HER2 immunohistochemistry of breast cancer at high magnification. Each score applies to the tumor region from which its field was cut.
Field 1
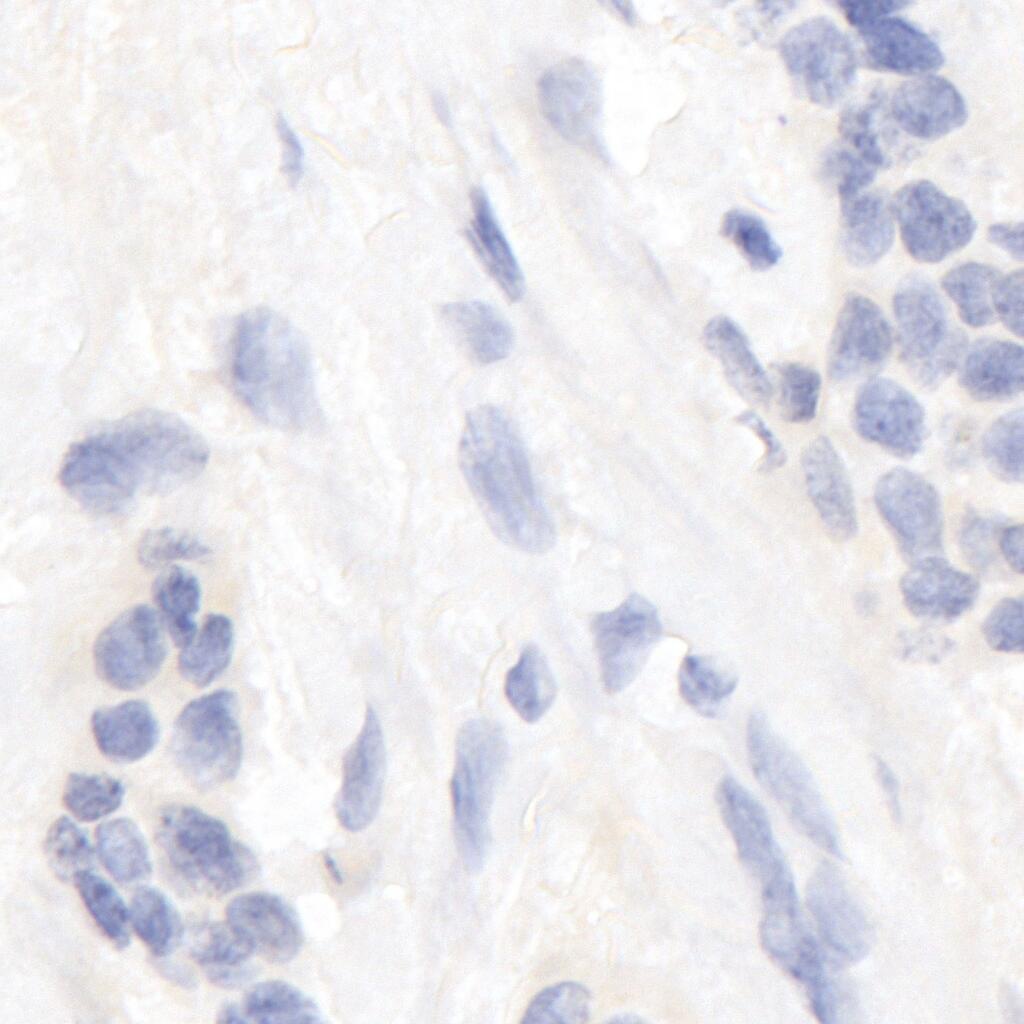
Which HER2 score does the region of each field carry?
The region scores 0, which is negative. A patient's HER2 score is read over the whole tumor, not one field.
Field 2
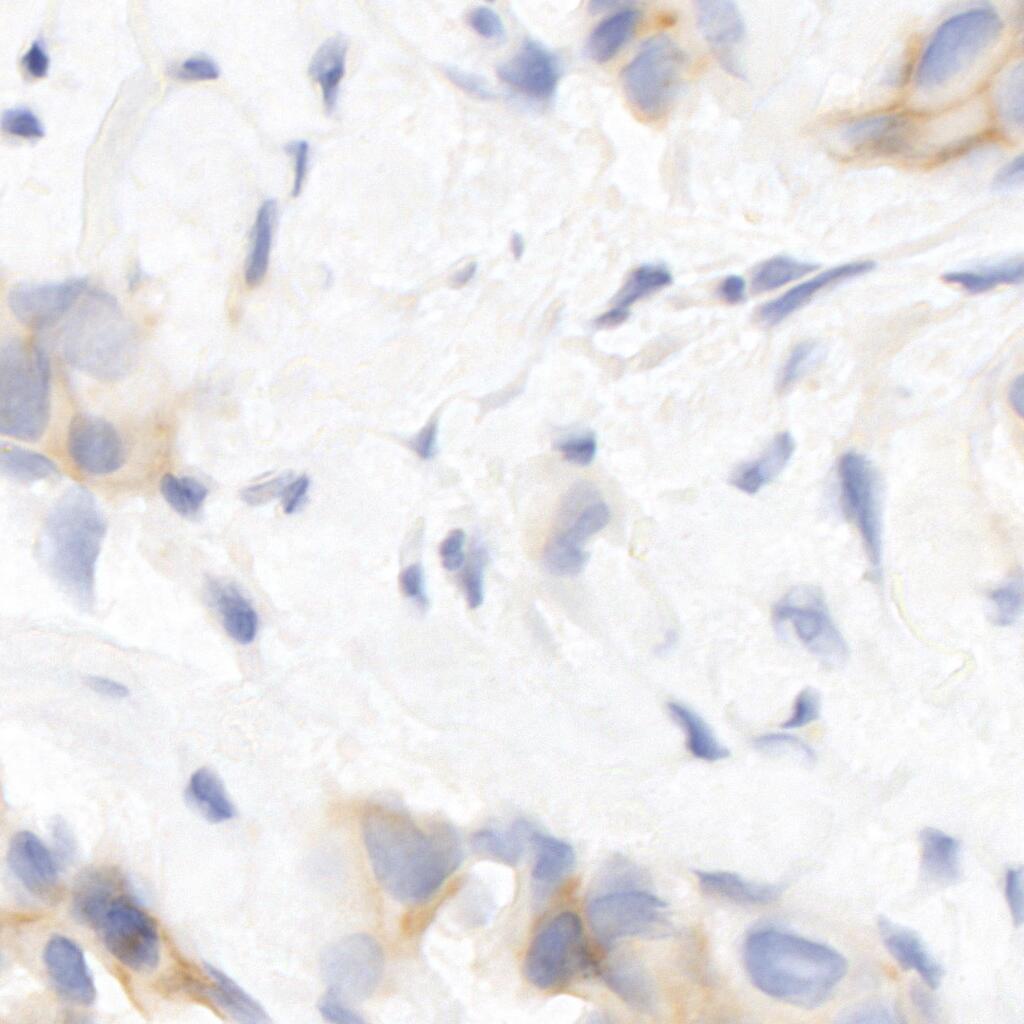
The region is negative for HER2 by immunohistochemistry (score 1+).
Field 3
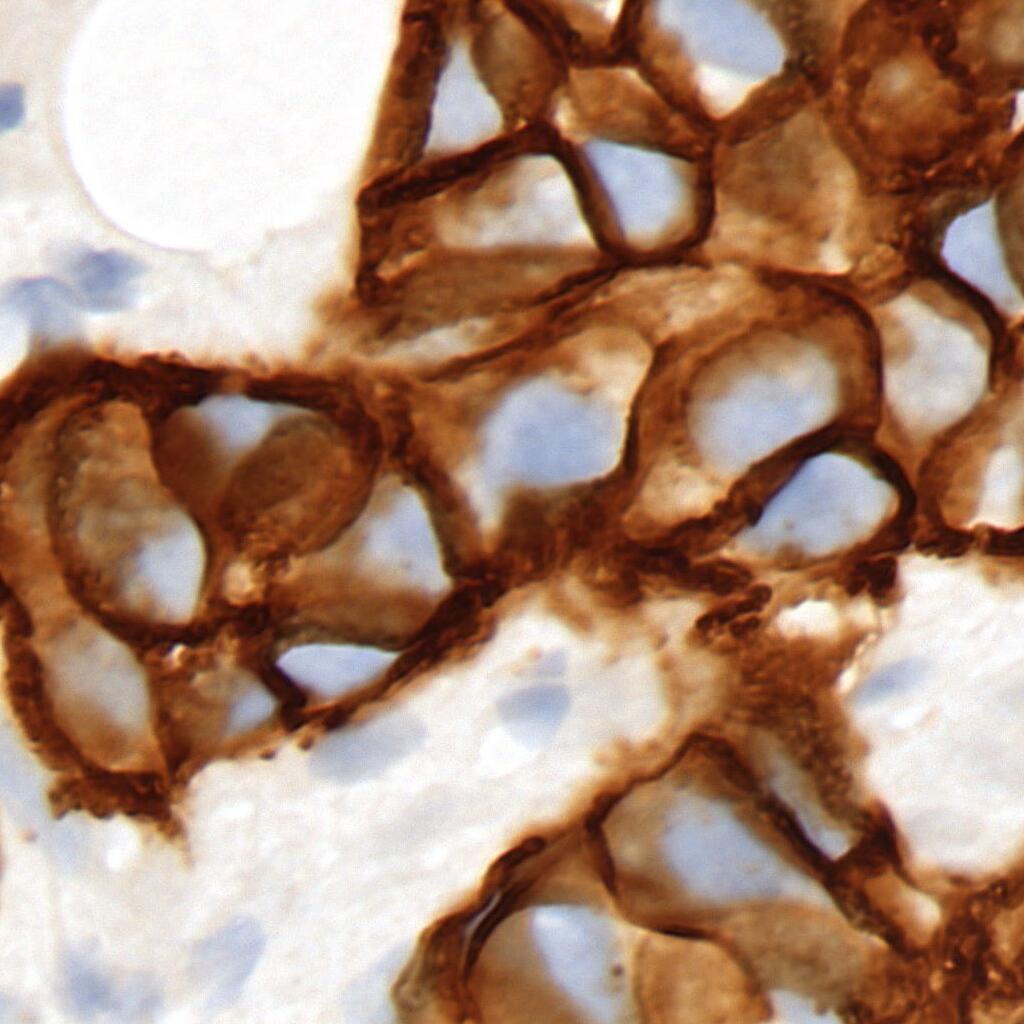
The region is positive for HER2 by immunohistochemistry (score 3+).
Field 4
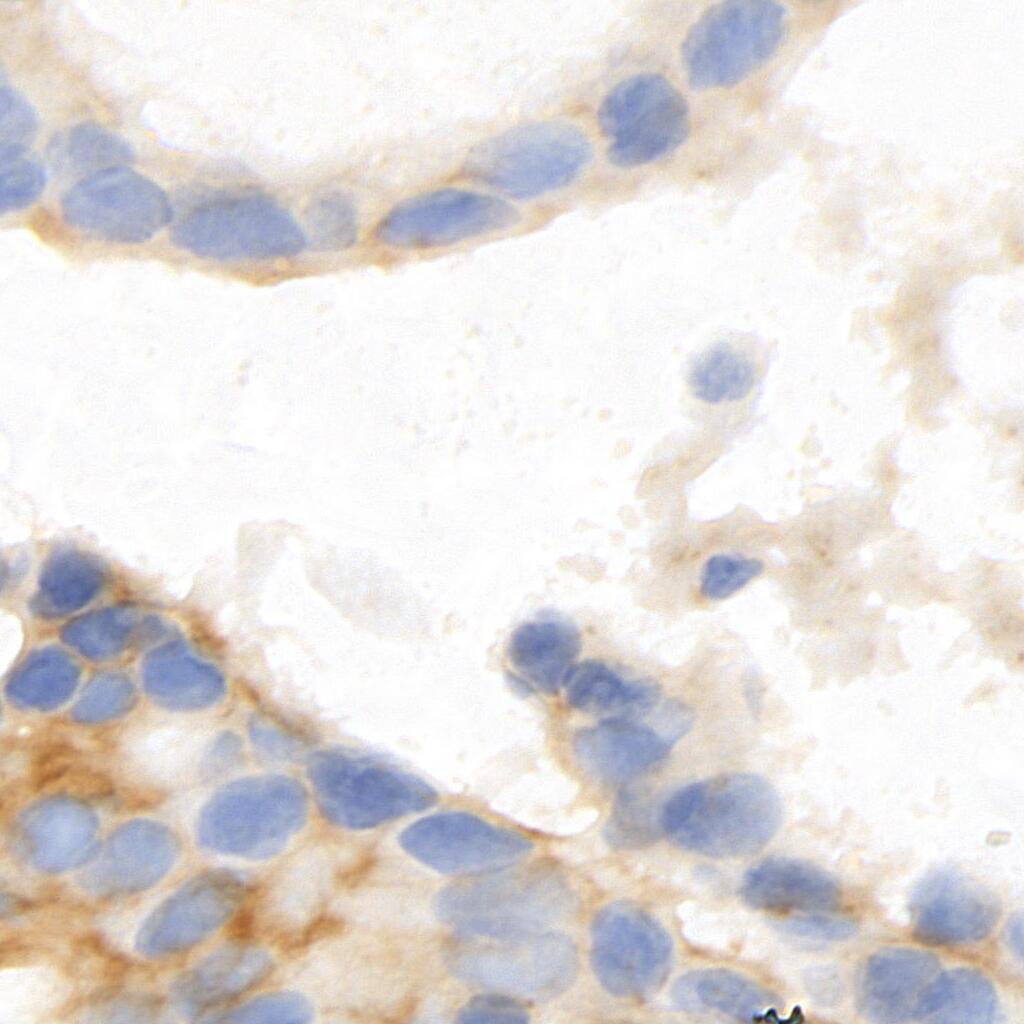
HER2 score of the region: 1+ (negative).